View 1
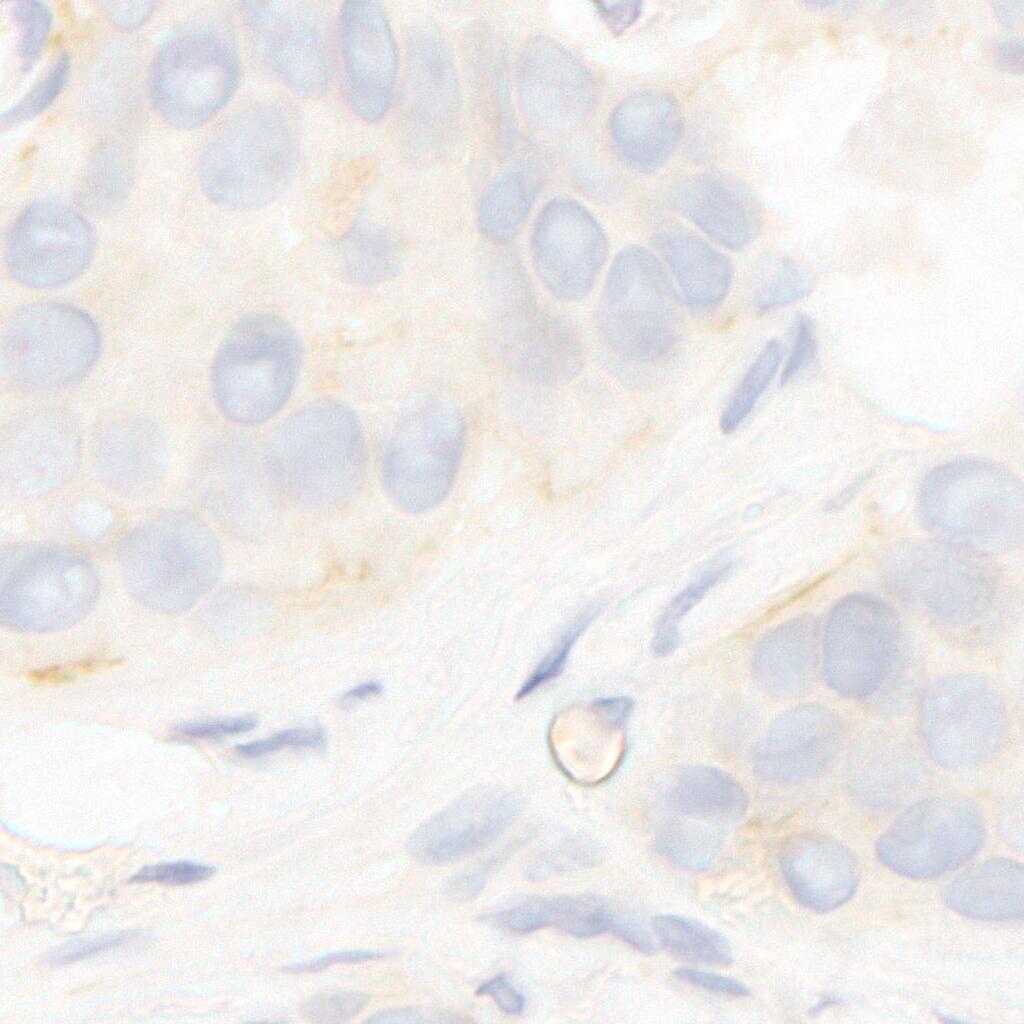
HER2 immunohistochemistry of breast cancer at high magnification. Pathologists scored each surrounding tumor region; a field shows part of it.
Region's HER2 IHC score: 0 (negative).
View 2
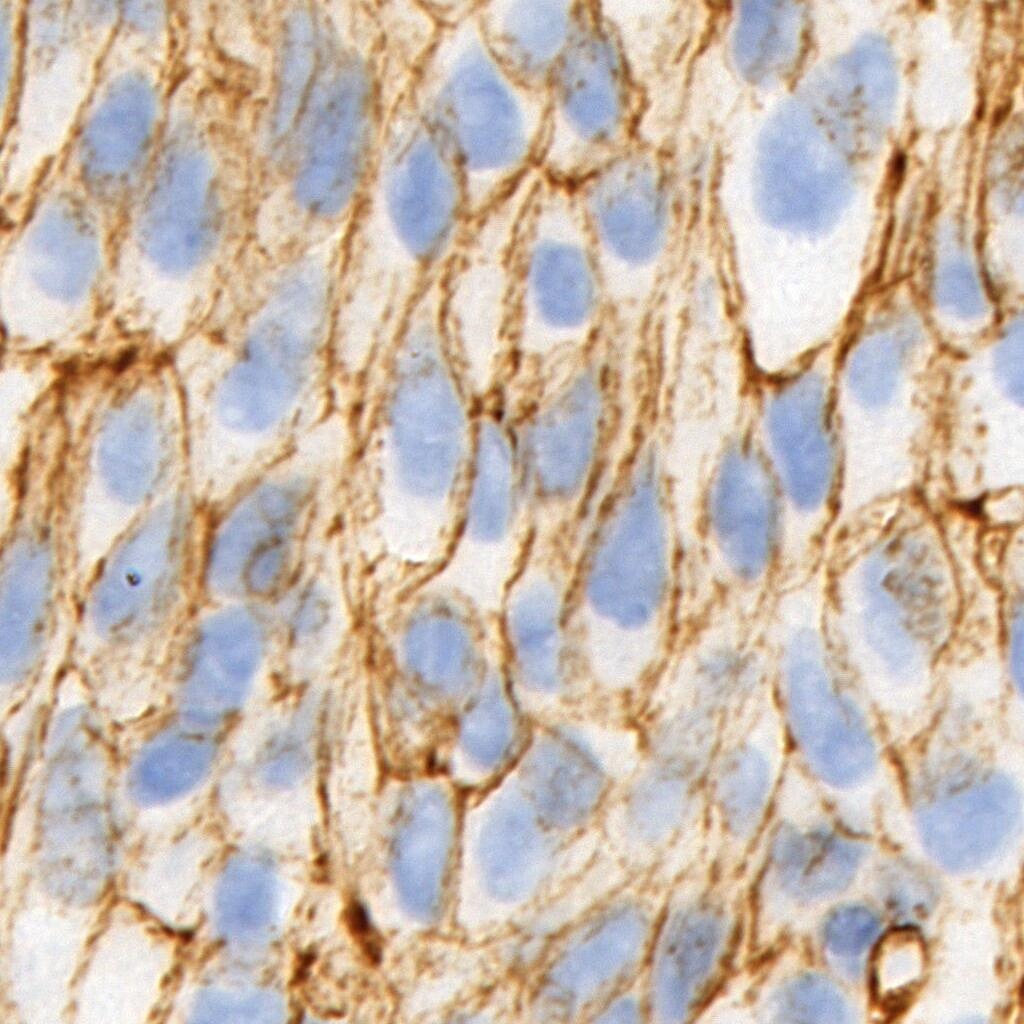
The region scores 2+, a score defined as weak to moderate circumferential membrane staining in over 10% of tumor cells. The result is equivocal.
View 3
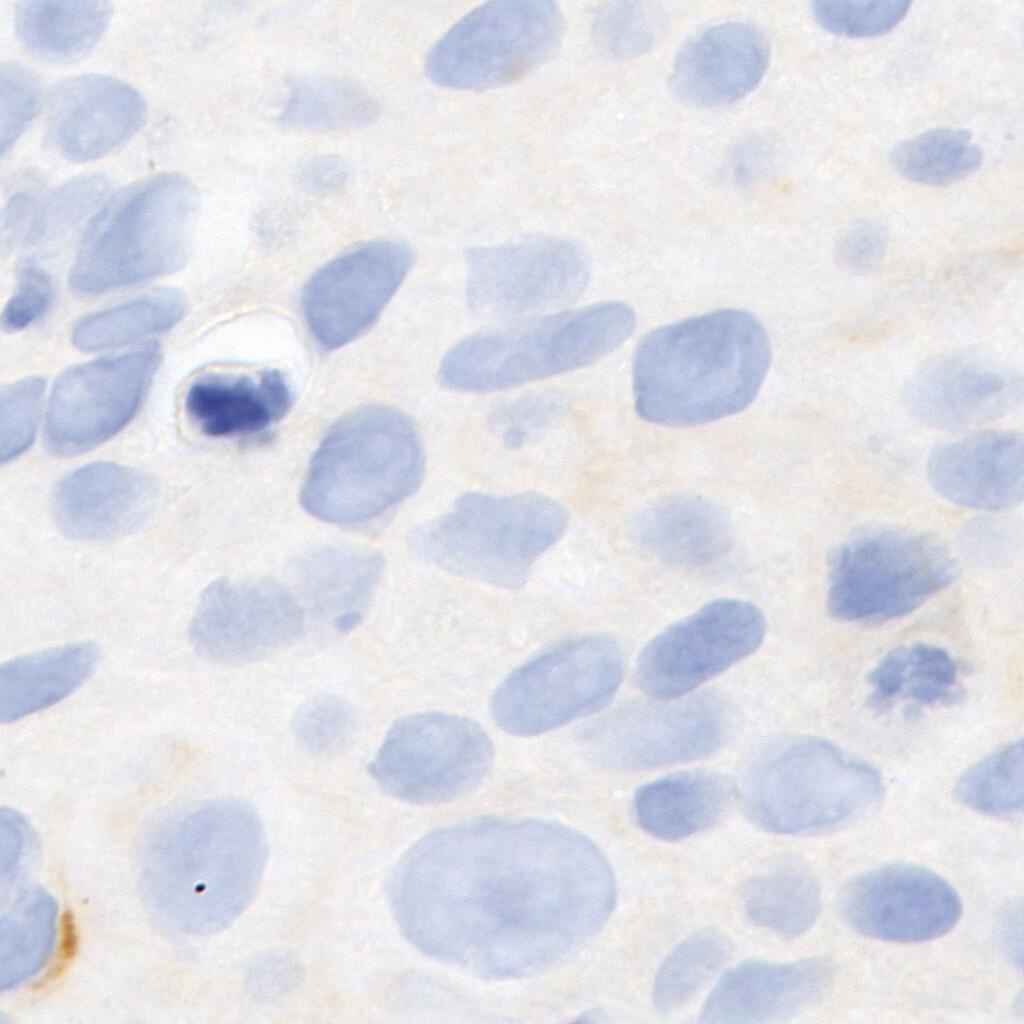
The region is negative for HER2 by immunohistochemistry (score 0).
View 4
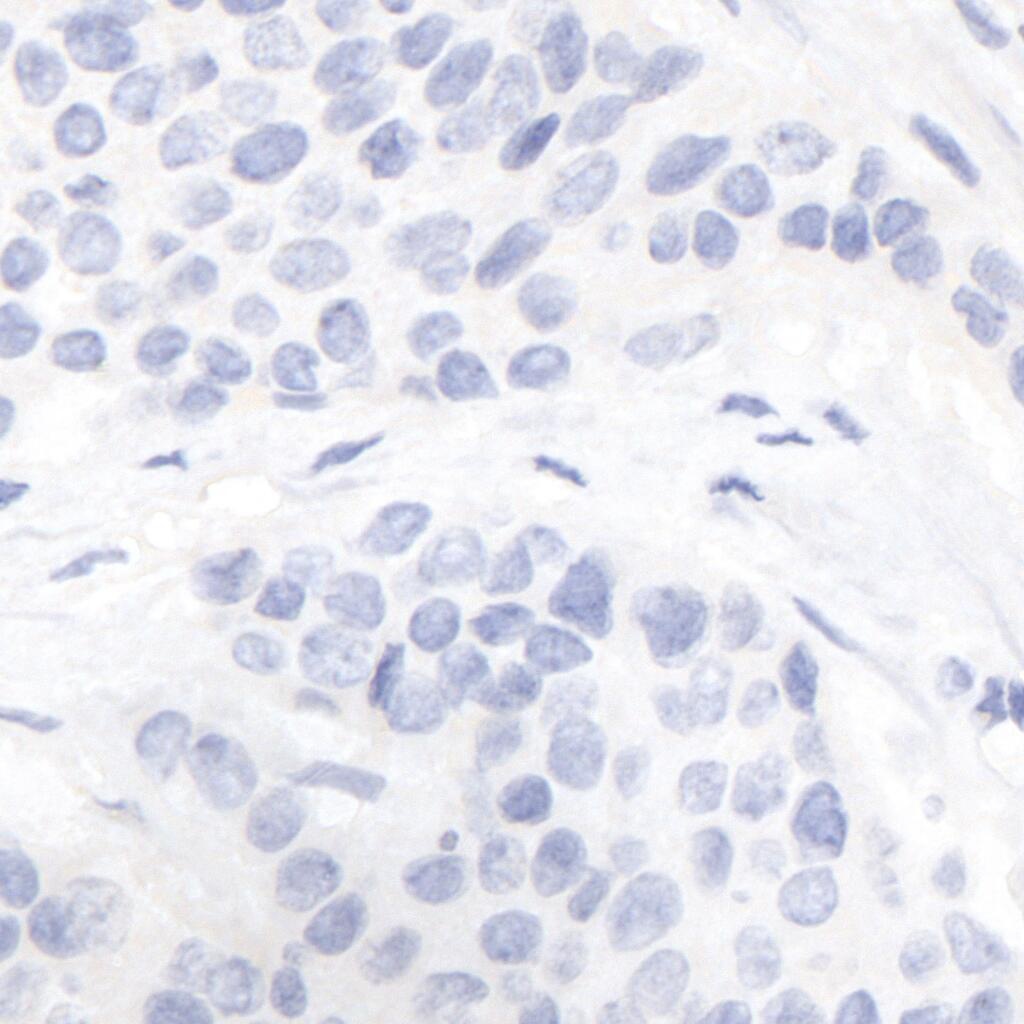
IHC score of the tumor region: 0 (negative).